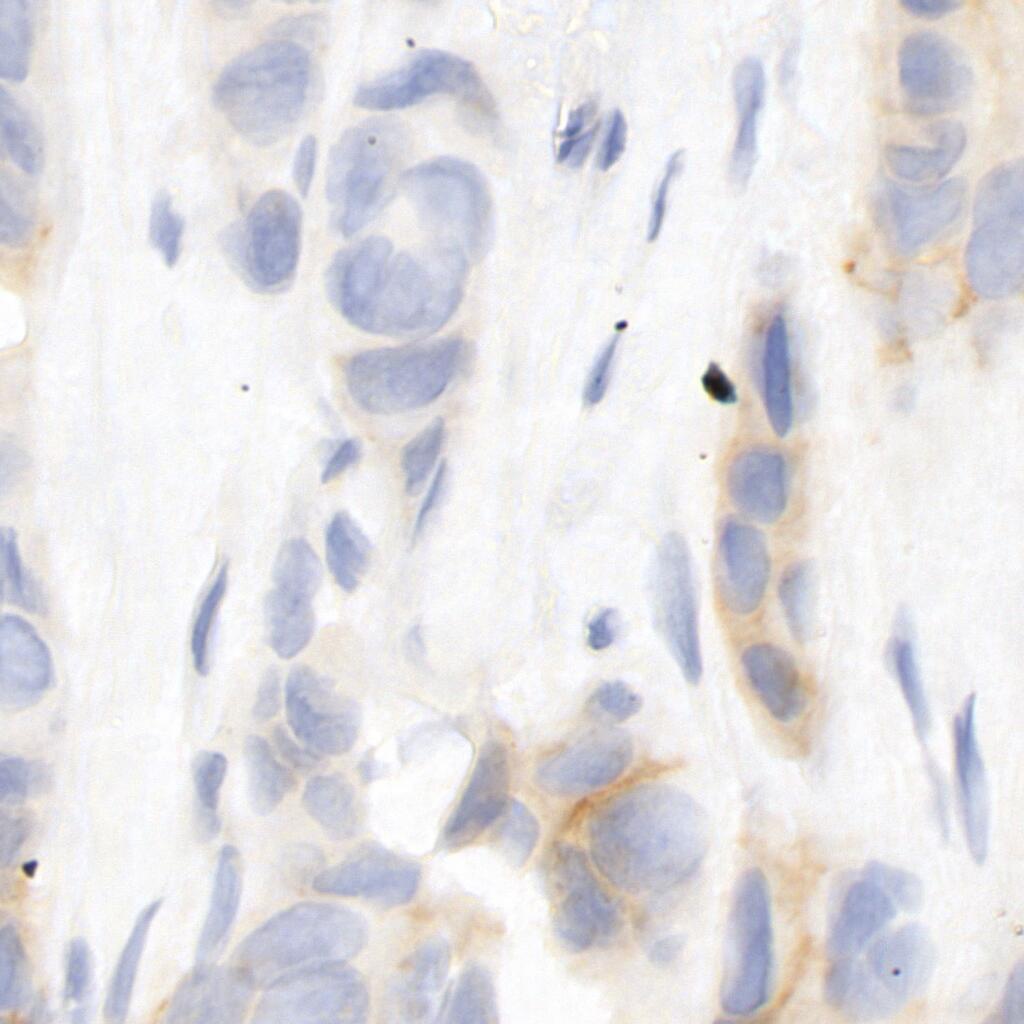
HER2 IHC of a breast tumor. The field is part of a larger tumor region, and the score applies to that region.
IHC score of the tumor region: 1+
Interpretation: negative